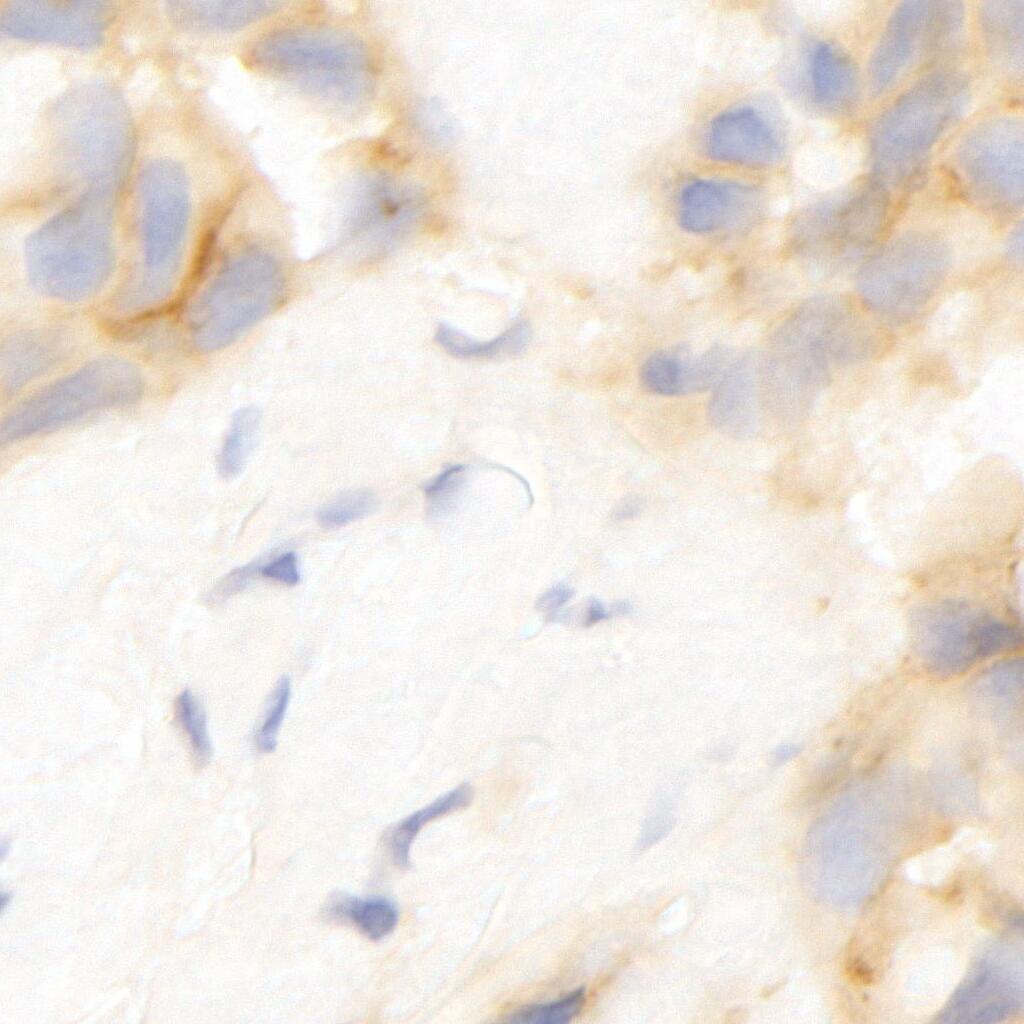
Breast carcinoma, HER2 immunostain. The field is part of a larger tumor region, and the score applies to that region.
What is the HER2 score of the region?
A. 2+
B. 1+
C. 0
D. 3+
B. 1+